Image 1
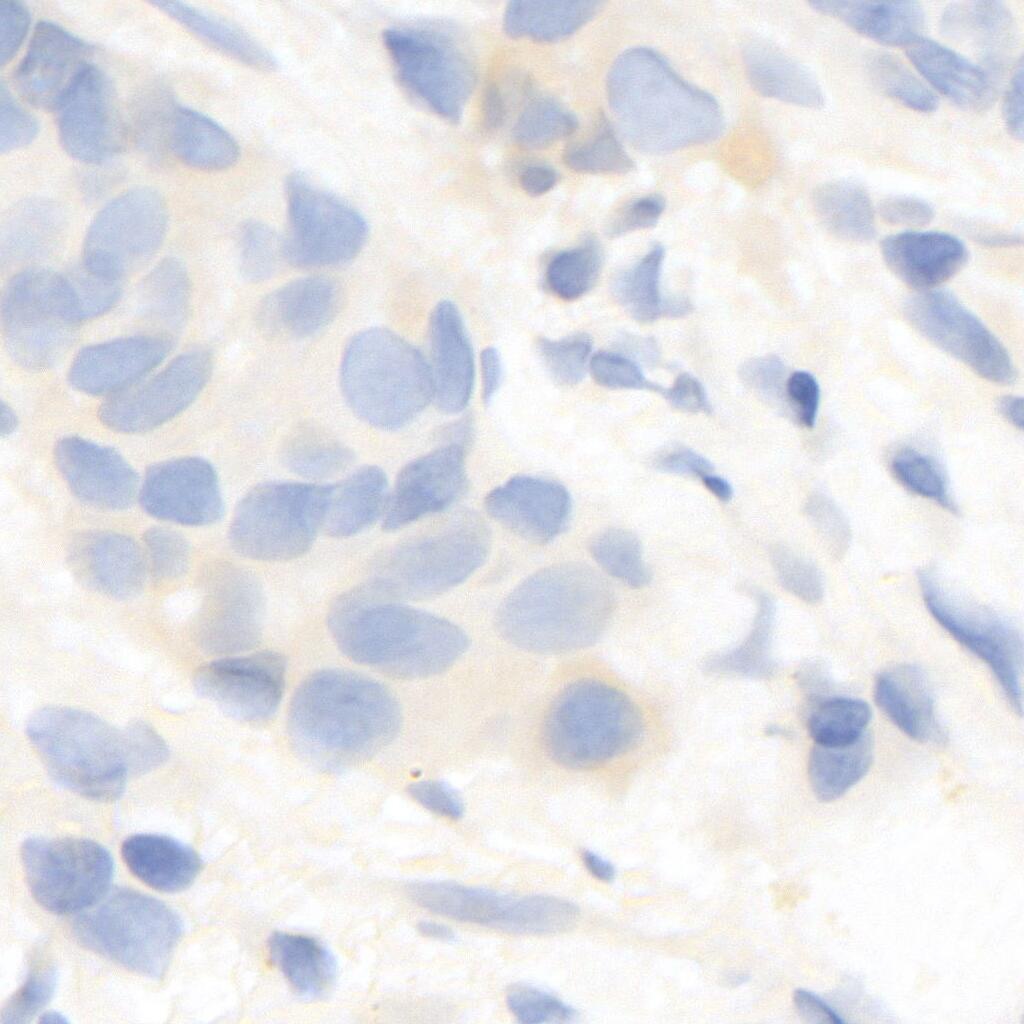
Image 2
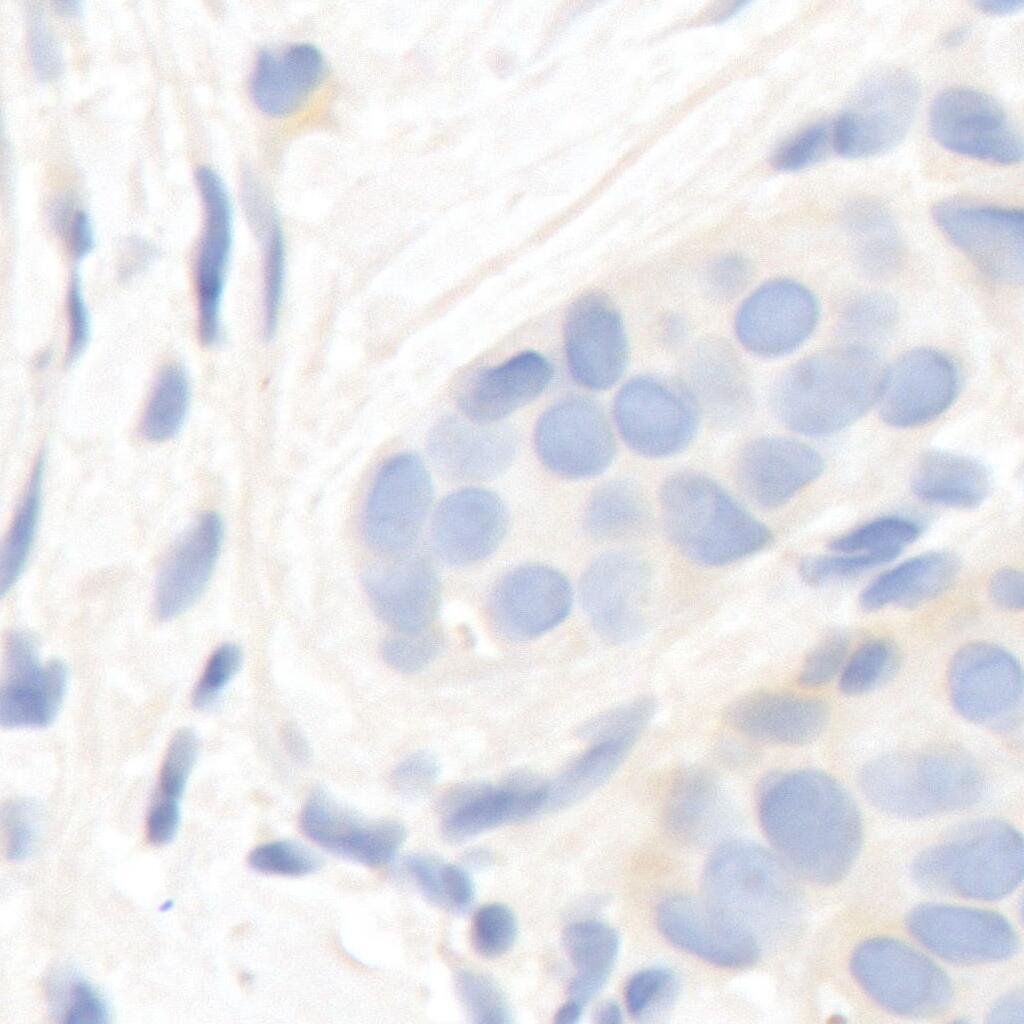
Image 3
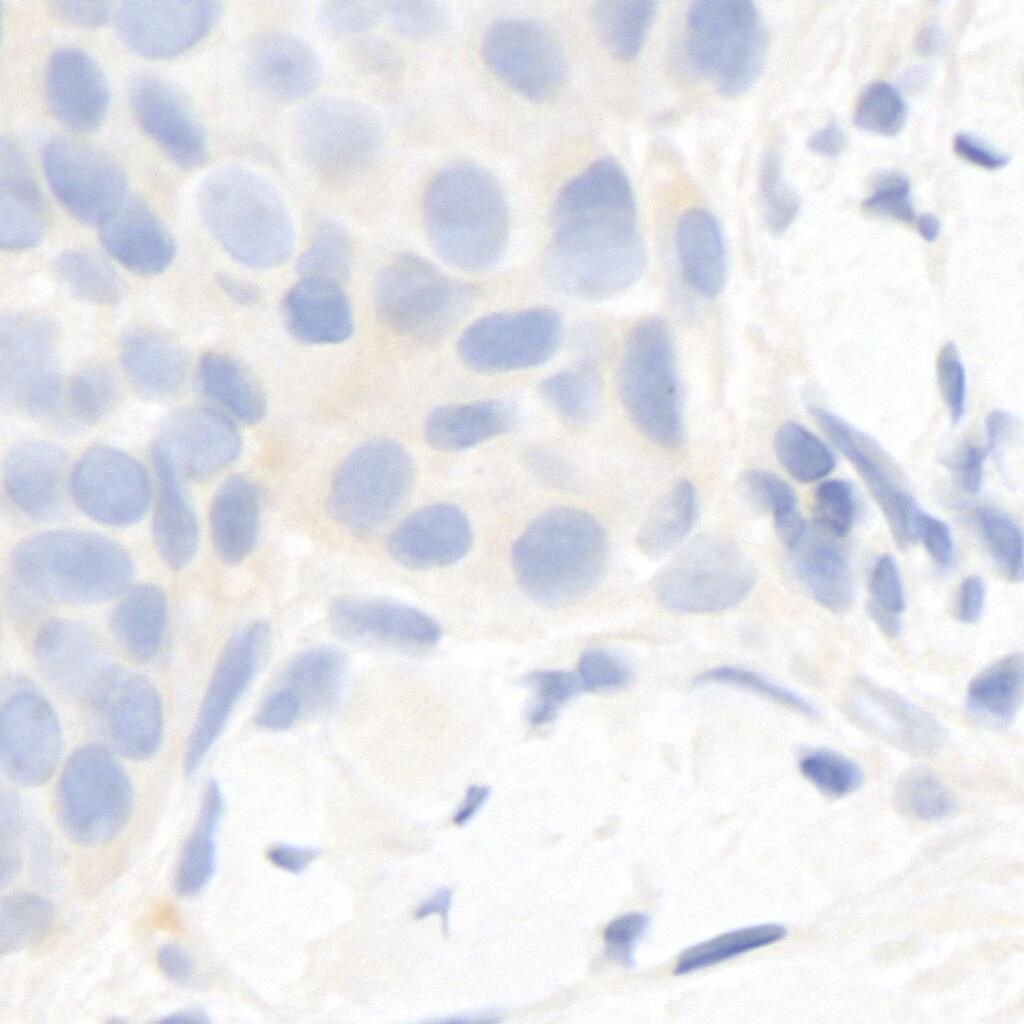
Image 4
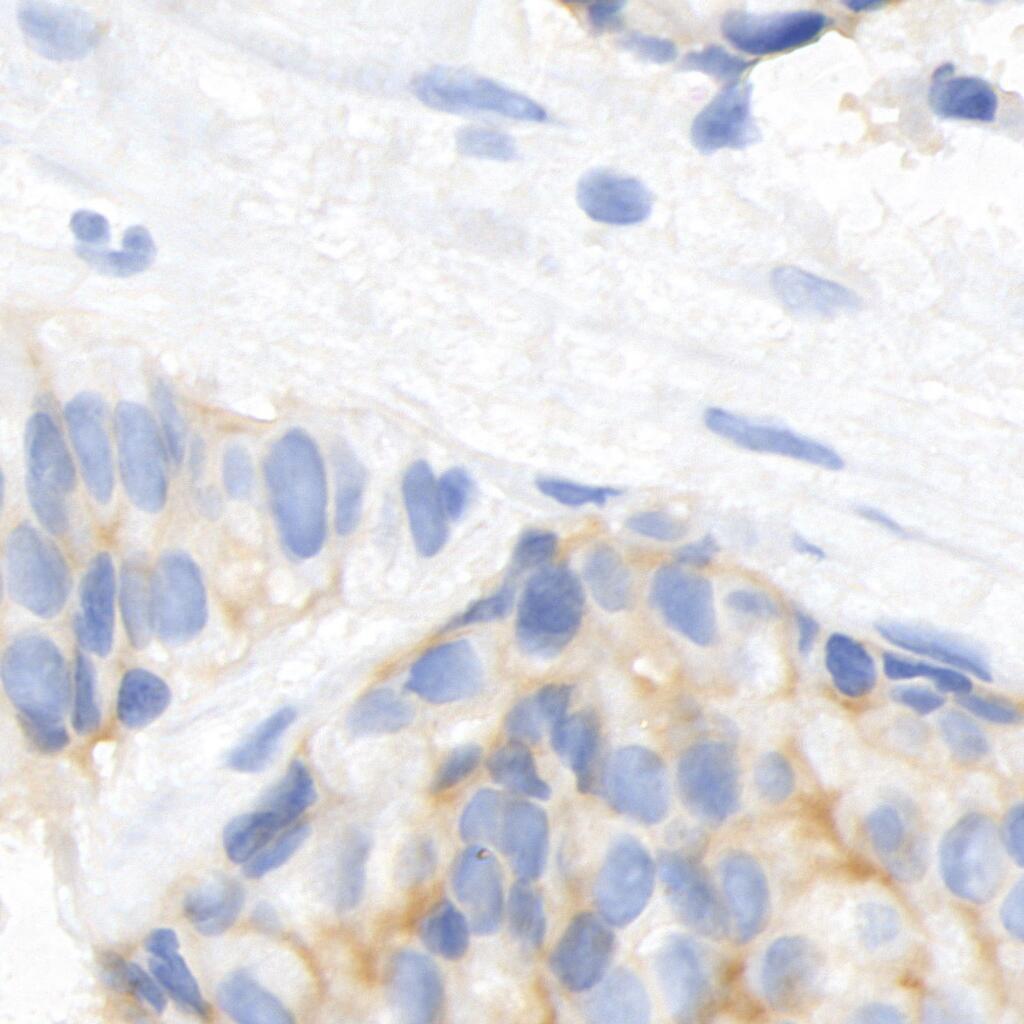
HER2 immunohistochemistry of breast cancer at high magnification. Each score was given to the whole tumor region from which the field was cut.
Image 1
IHC score of the tumor region: 0
Interpretation: negative
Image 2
Region's HER2 IHC score: 0
Interpretation: negative
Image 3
IHC score of the tumor region: 0
Interpretation: negative
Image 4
IHC score of the tumor region: 1+
Interpretation: negative